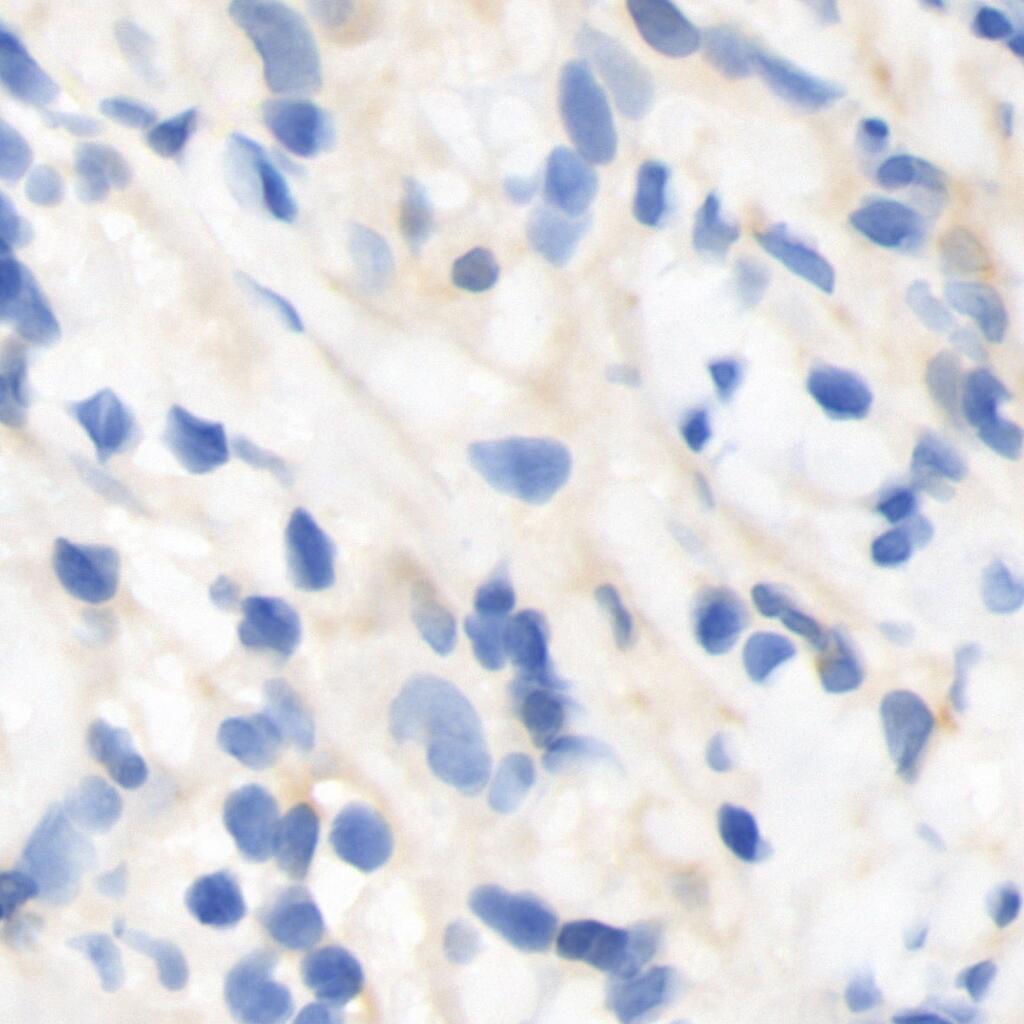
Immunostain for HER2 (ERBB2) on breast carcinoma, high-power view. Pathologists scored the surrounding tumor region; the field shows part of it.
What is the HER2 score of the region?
The region scores 0, which is negative.